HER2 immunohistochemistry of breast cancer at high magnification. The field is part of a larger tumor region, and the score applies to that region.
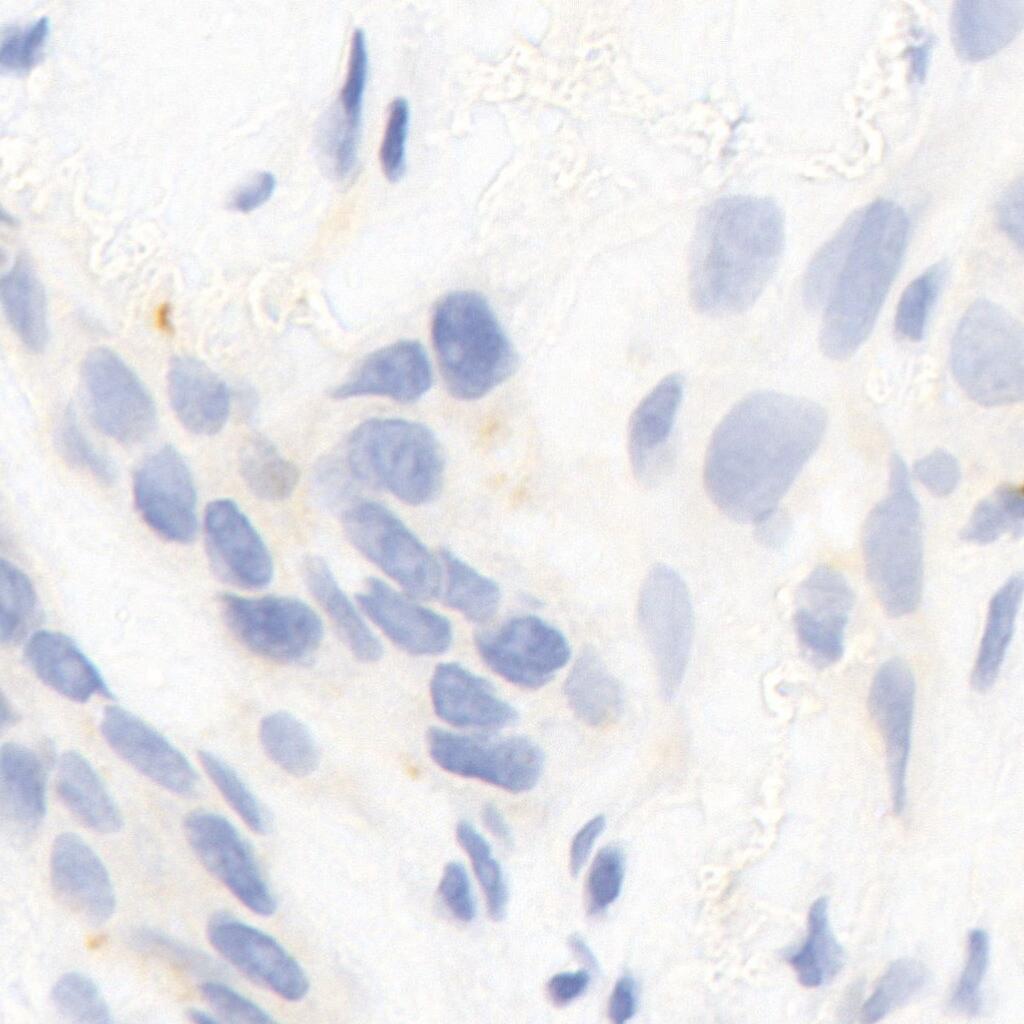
HER2 score of the region: 0
Interpretation: negative